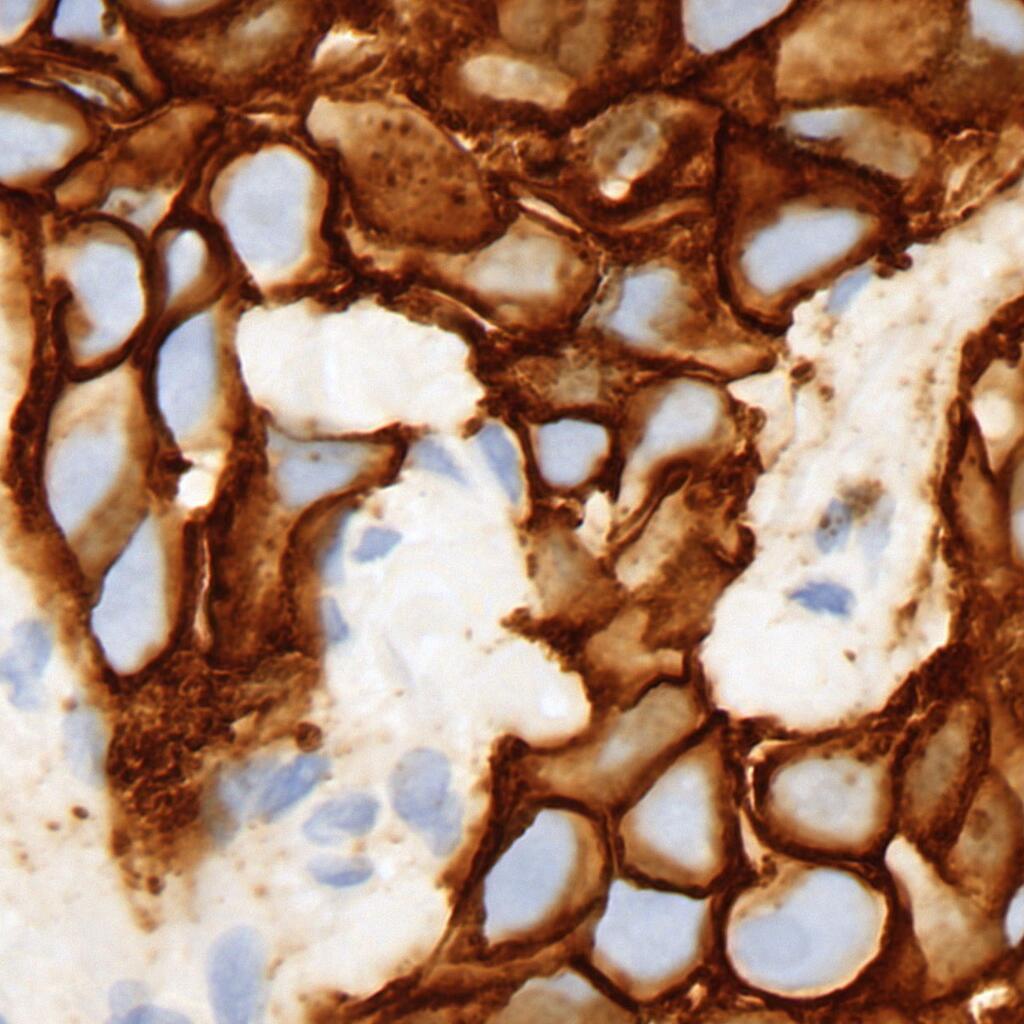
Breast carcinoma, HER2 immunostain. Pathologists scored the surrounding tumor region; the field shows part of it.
Region's HER2 IHC score: 3+, positive. This score means intense, complete circumferential membrane staining in over 10% of tumor cells.